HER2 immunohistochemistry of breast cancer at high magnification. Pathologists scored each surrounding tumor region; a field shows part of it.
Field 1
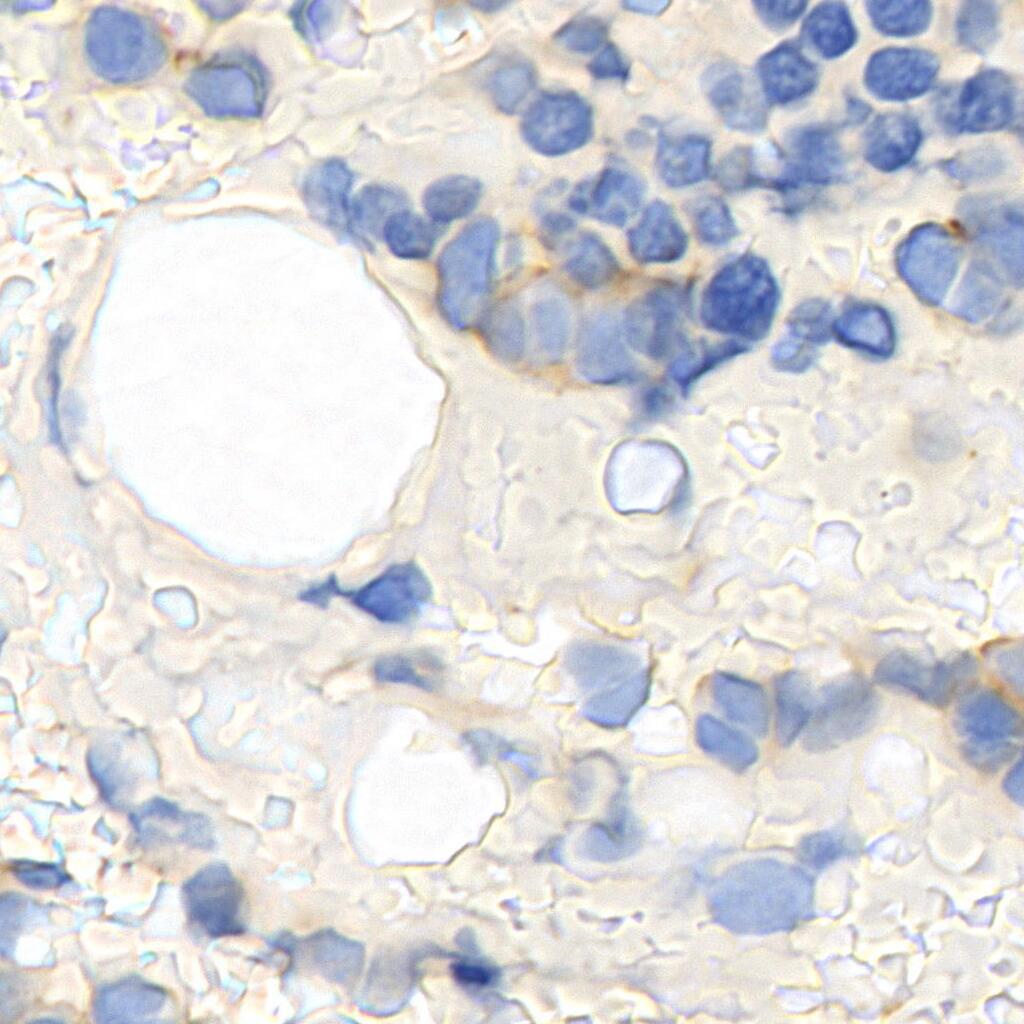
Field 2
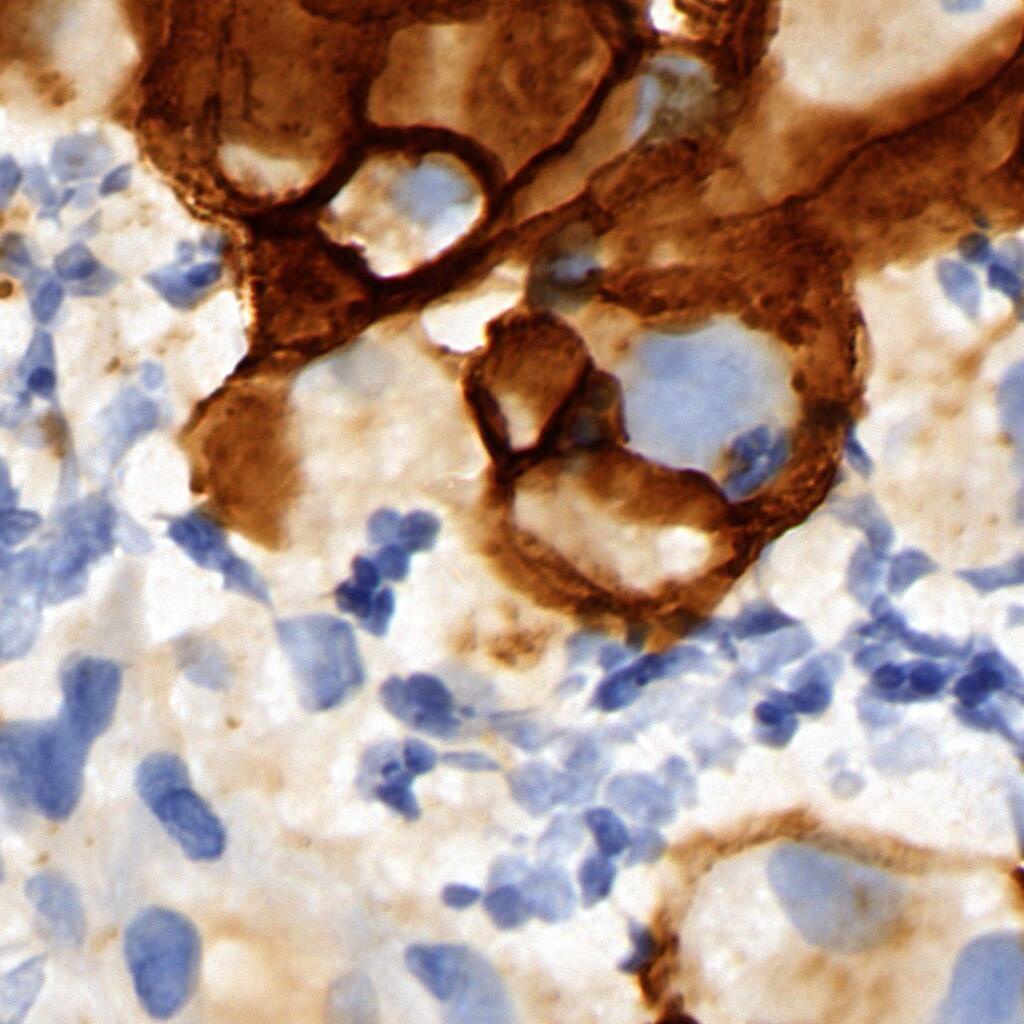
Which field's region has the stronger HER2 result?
The region of Field 2 (3+) scores higher than the region of Field 1 (1+).
Field 1: negative.
Field 2: positive.